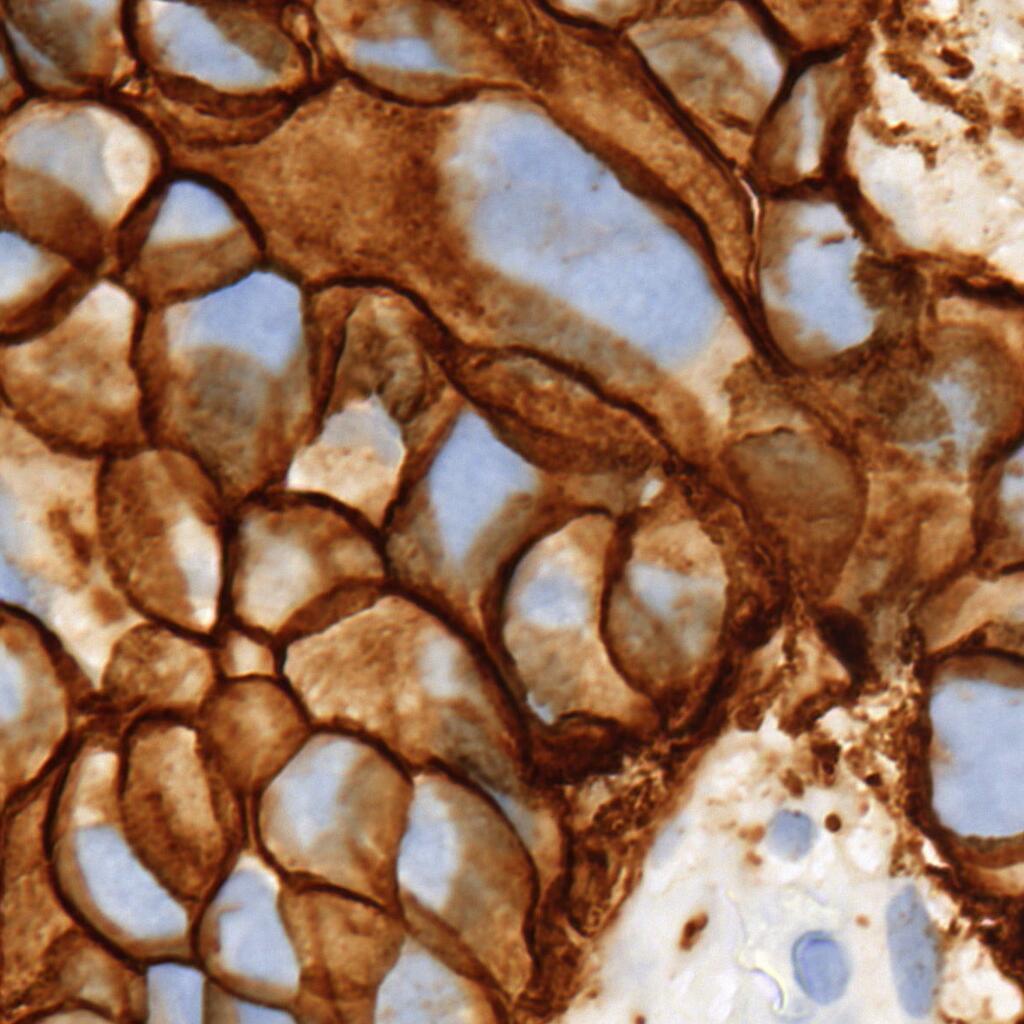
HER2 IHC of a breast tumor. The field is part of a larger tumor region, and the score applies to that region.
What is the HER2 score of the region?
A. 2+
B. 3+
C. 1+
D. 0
B. 3+